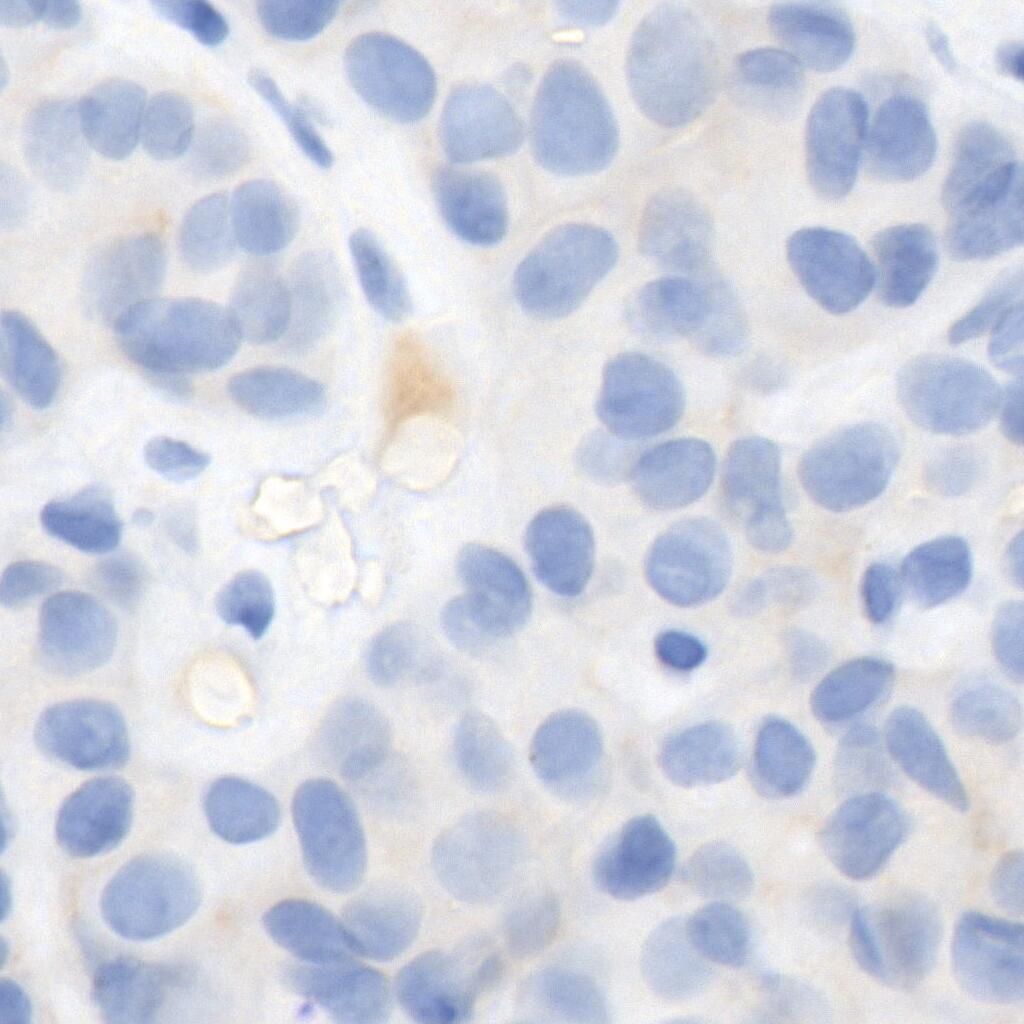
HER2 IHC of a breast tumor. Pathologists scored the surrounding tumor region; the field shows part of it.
IHC score of the tumor region: 0 (negative).